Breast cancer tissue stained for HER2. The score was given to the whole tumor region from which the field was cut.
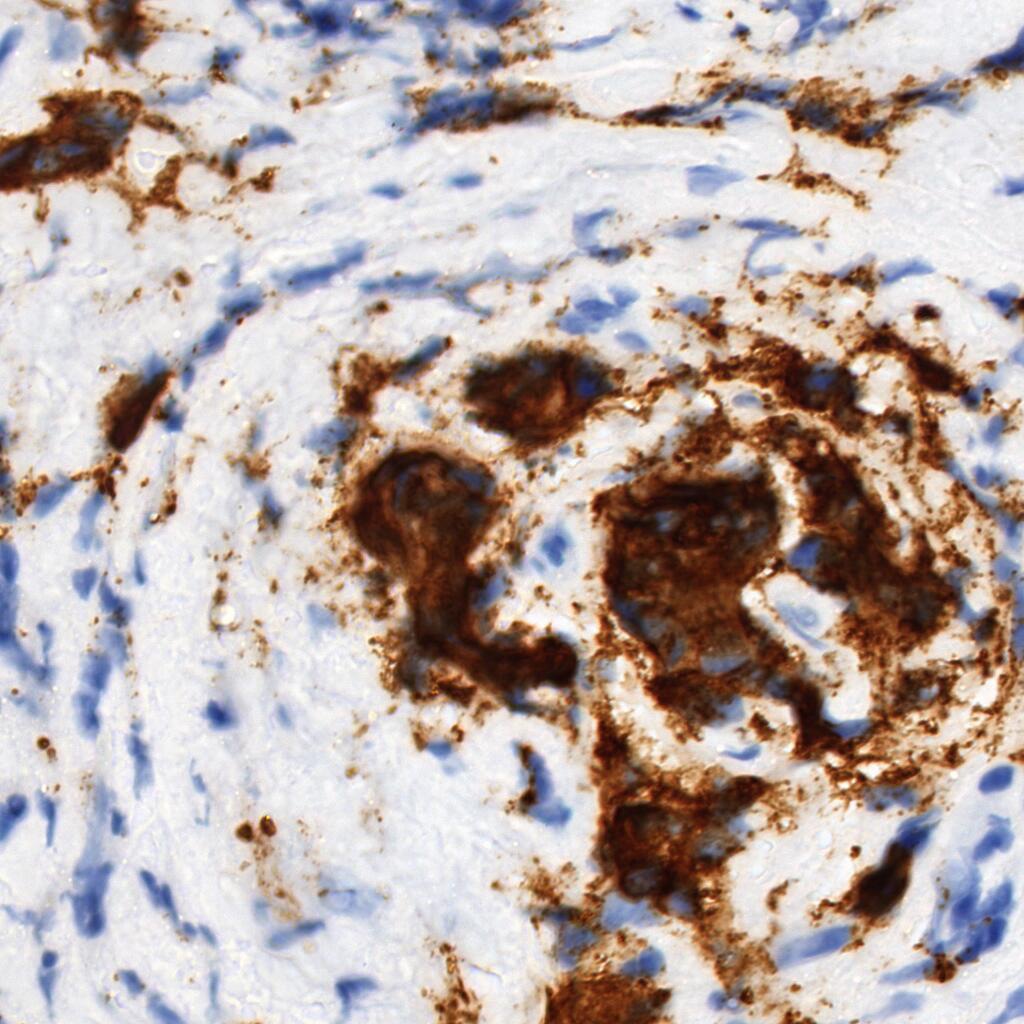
HER2 score of the region: 3+
Interpretation: positive